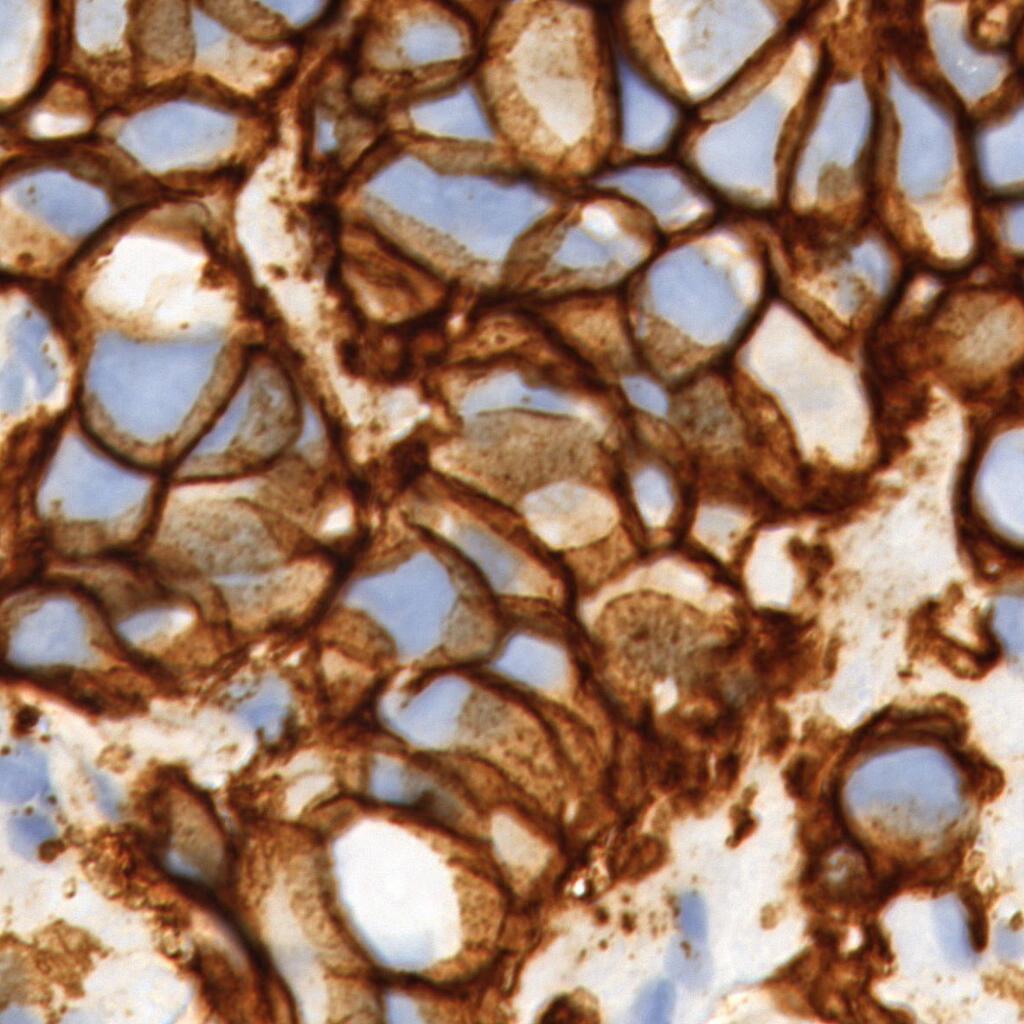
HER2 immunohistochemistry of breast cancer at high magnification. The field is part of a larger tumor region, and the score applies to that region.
IHC score of the tumor region: 3+
Interpretation: positive